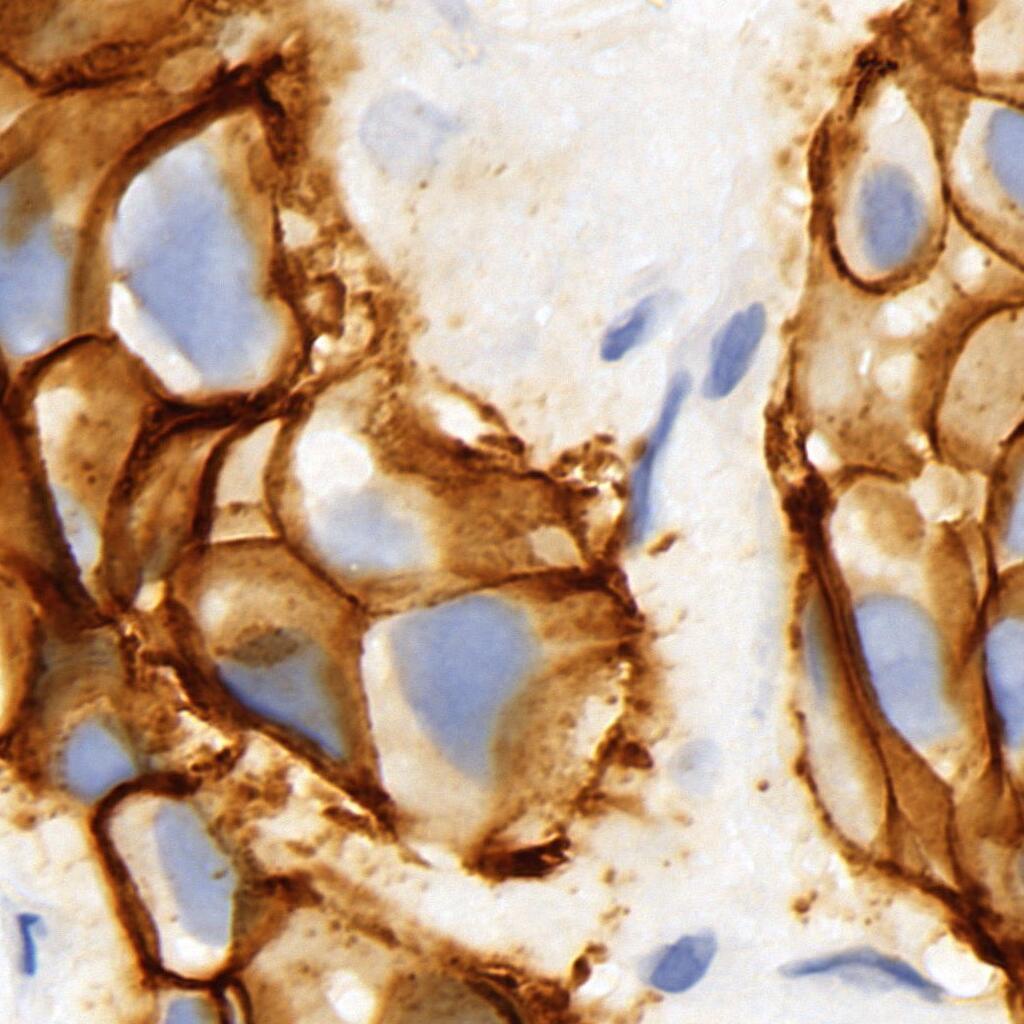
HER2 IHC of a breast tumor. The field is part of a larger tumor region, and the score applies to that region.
The region scores 3+, a score defined as intense, complete circumferential membrane staining in over 10% of tumor cells. The result is positive.